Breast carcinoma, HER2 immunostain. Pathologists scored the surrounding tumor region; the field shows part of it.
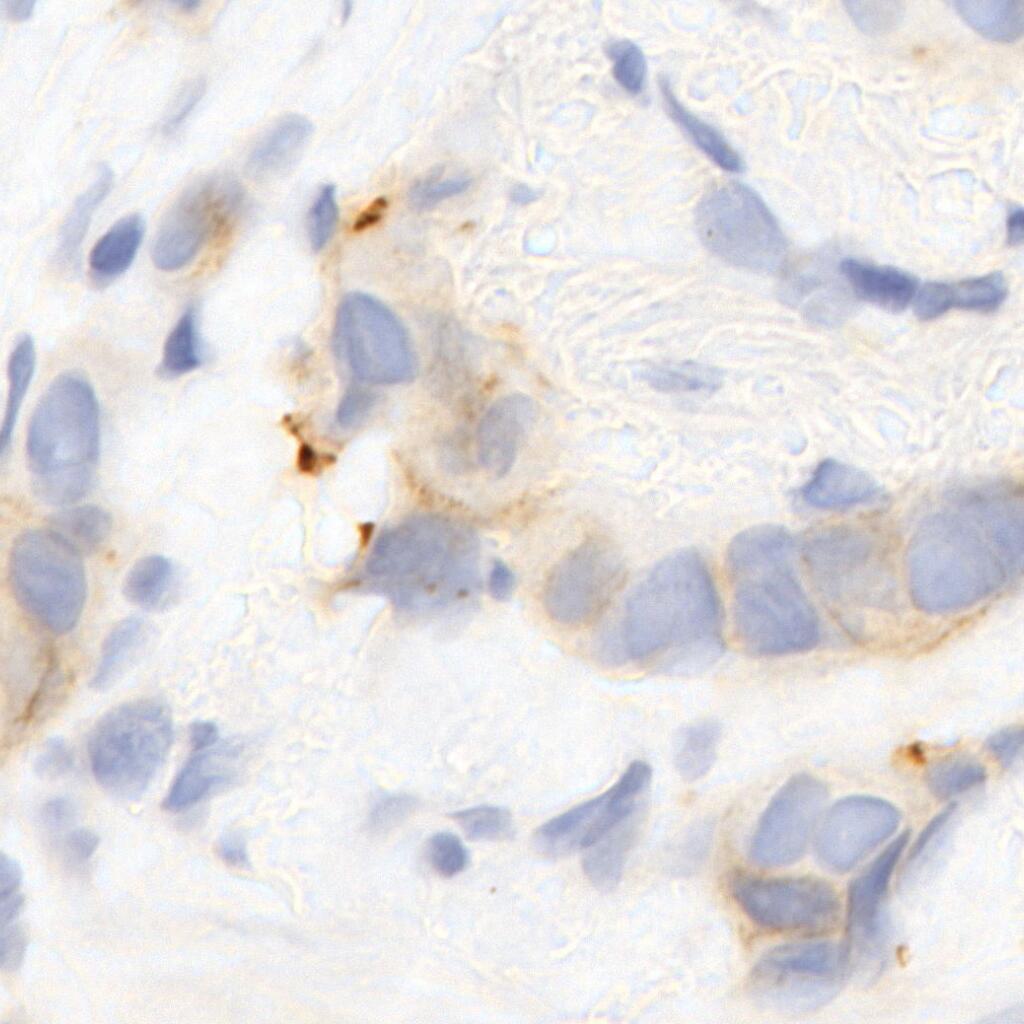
HER2 score of the region: 1+
Interpretation: negative